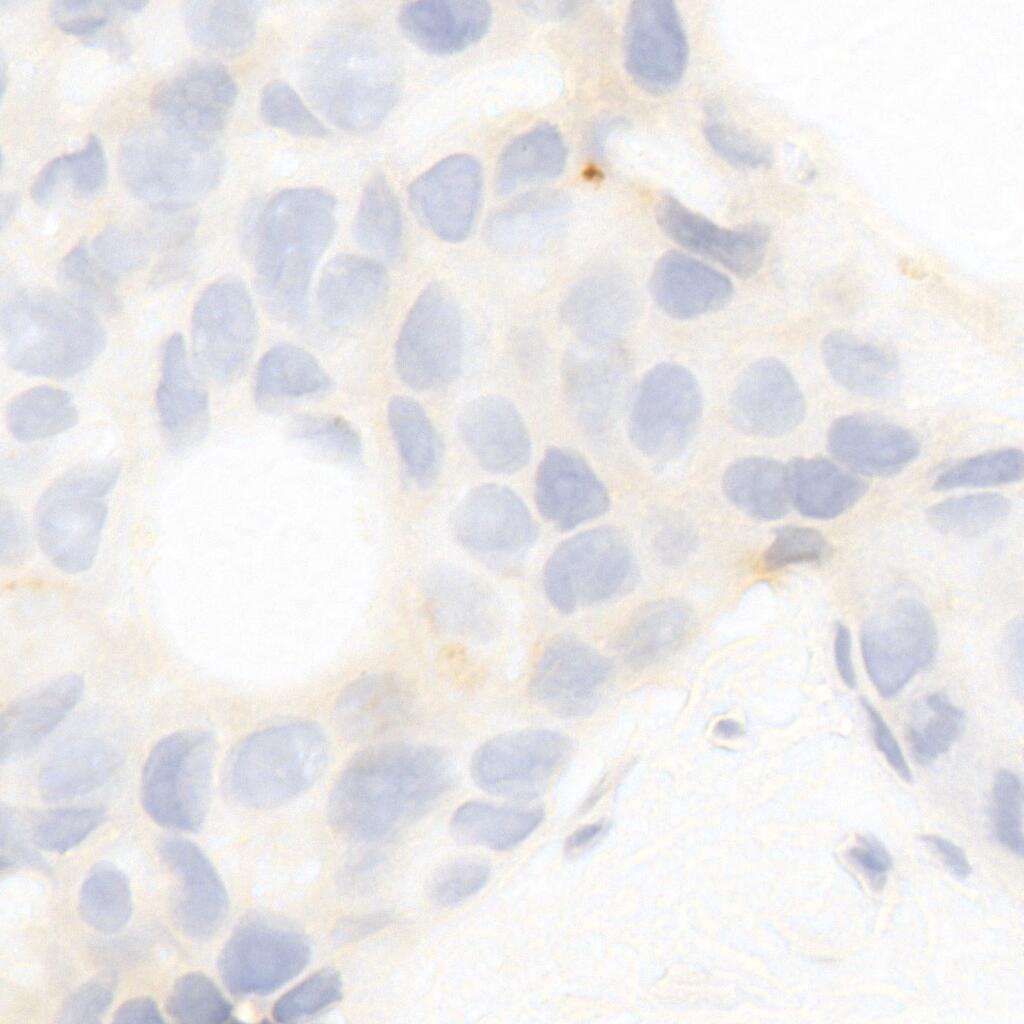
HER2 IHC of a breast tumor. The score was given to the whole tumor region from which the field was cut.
{"region_her2_ihc_score": "0", "interpretation": "negative"}